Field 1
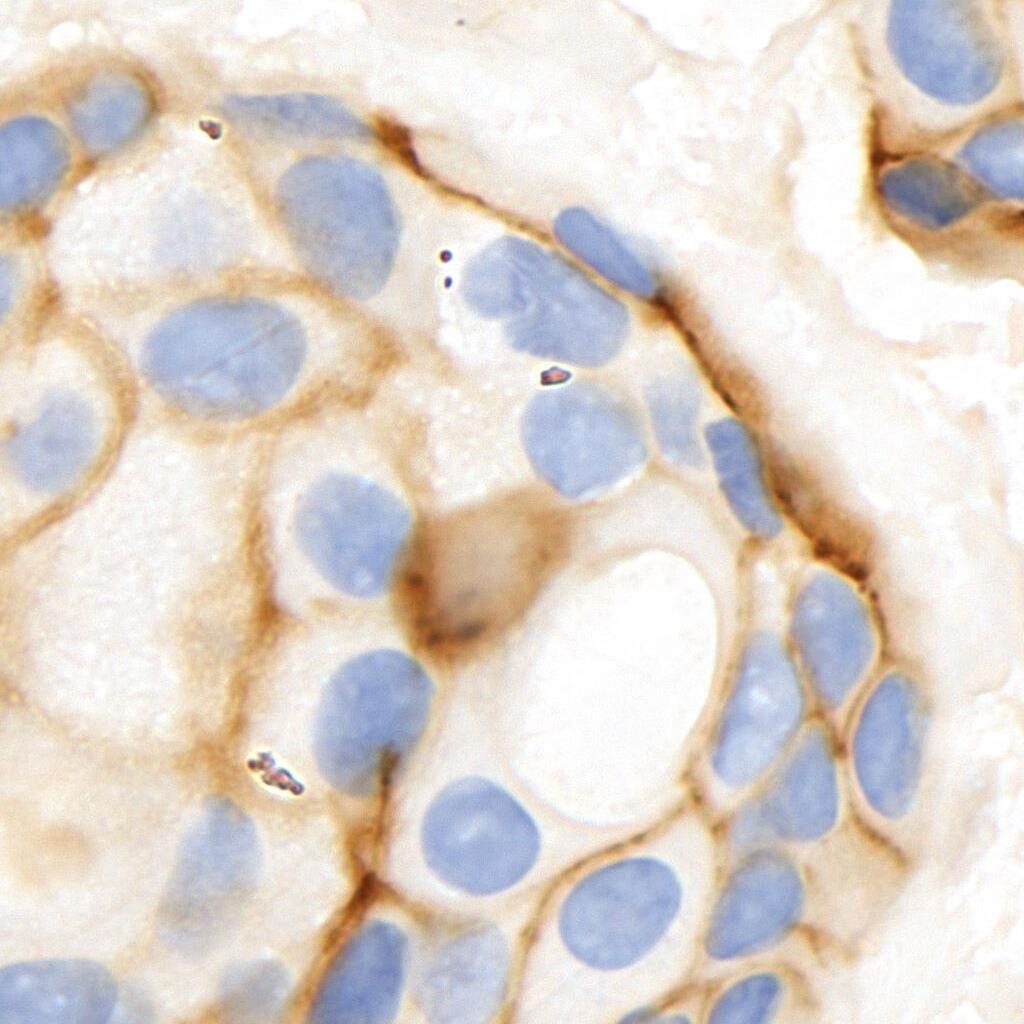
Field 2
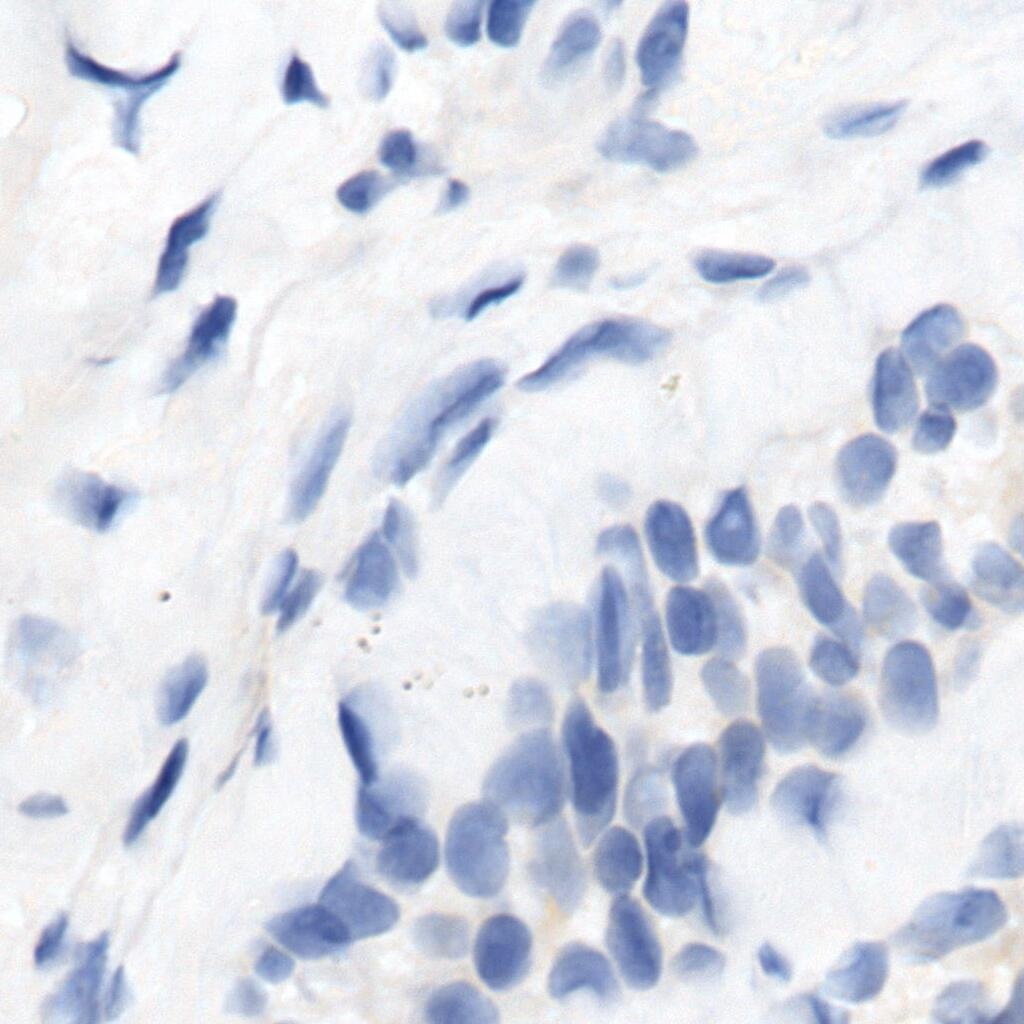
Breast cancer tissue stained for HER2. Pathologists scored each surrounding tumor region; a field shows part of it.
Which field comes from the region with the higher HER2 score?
The region of Field 1 (2+) scores higher than the region of Field 2 (0).
Field 1: equivocal.
Field 2: negative.